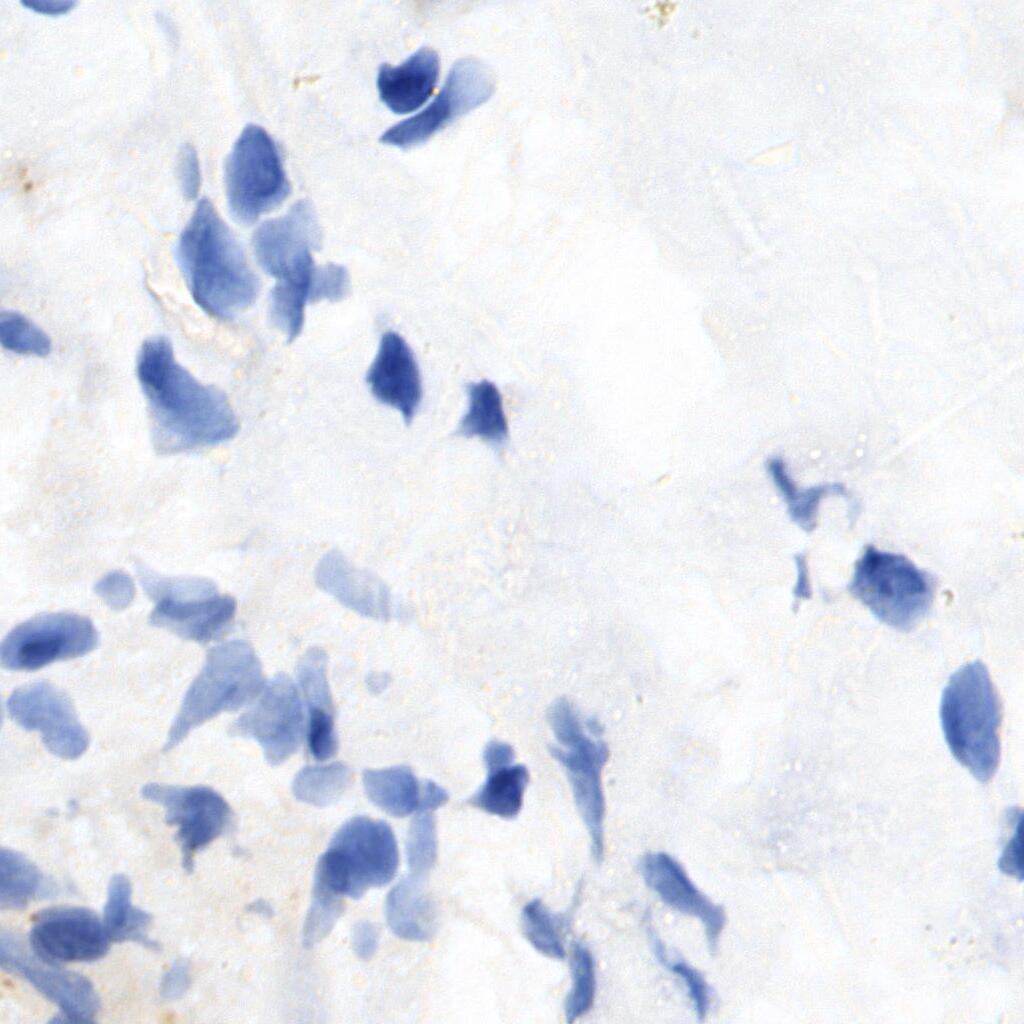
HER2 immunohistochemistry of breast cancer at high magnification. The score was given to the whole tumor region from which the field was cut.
The region scores 0, which is negative.